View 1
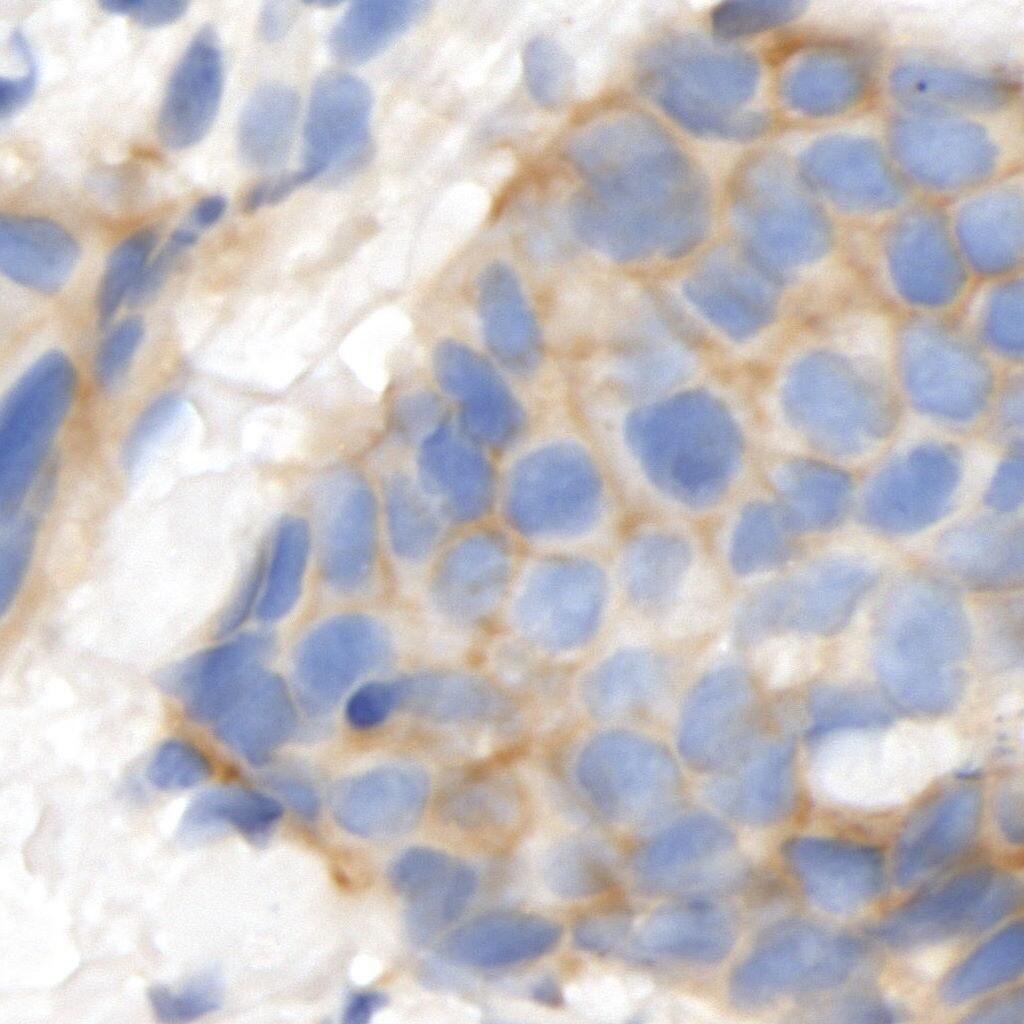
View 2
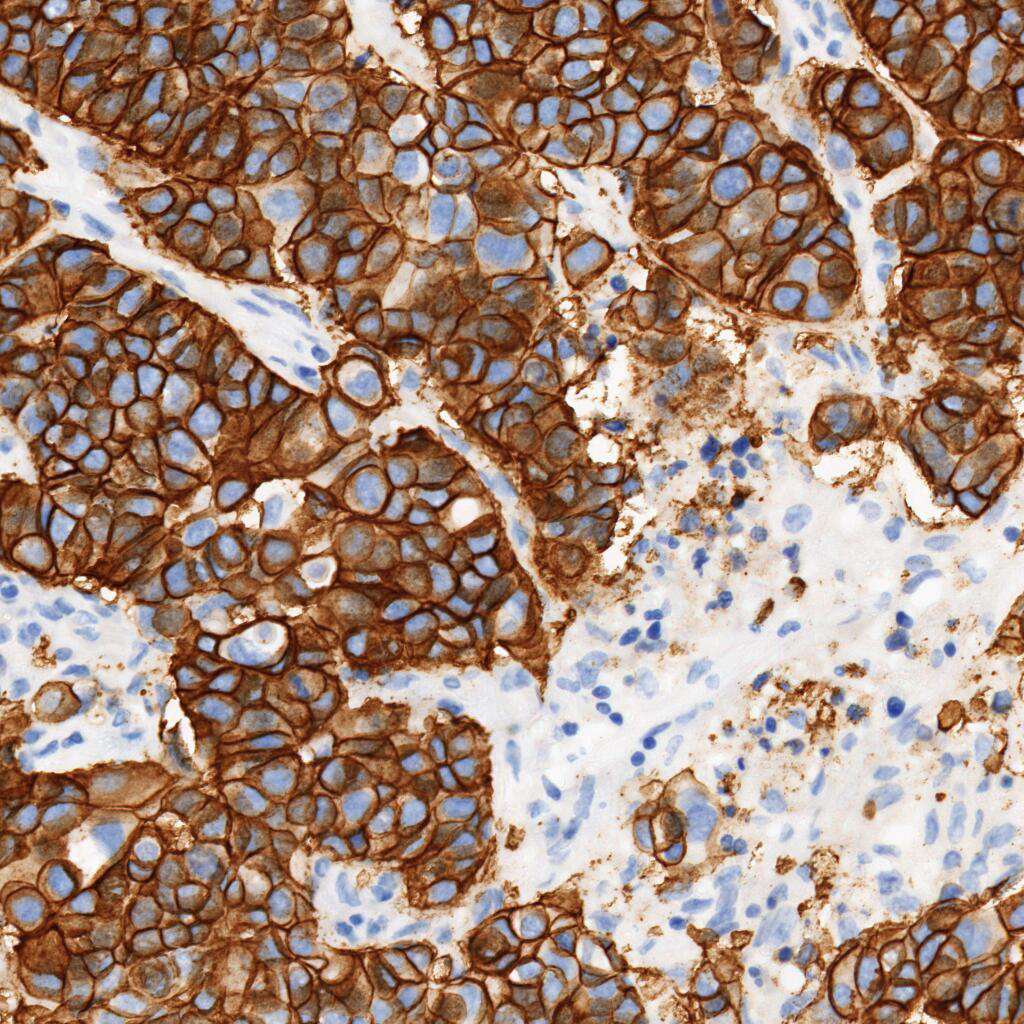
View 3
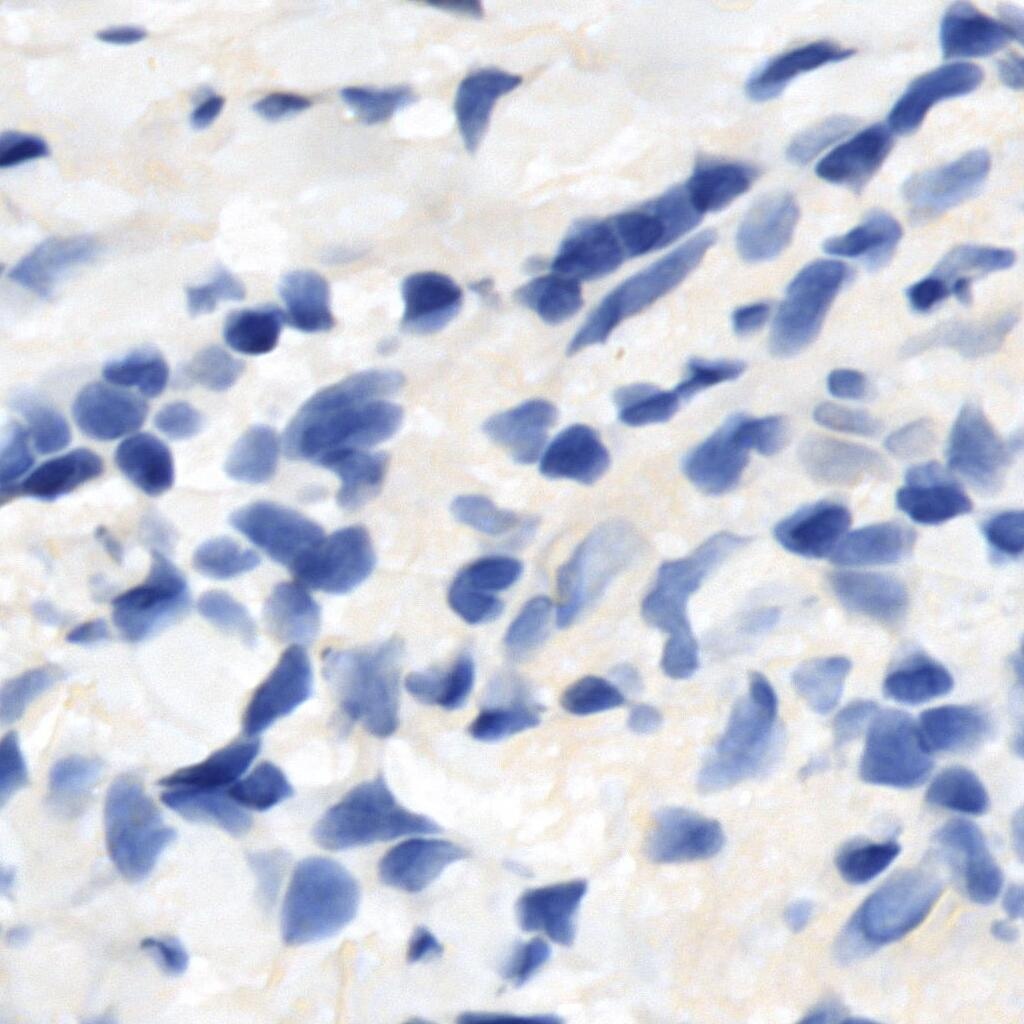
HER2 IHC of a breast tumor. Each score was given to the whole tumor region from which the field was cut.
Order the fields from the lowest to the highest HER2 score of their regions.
View 3 (0), View 1 (1+), View 2 (3+).
View 1: negative.
View 2: positive.
View 3: negative.